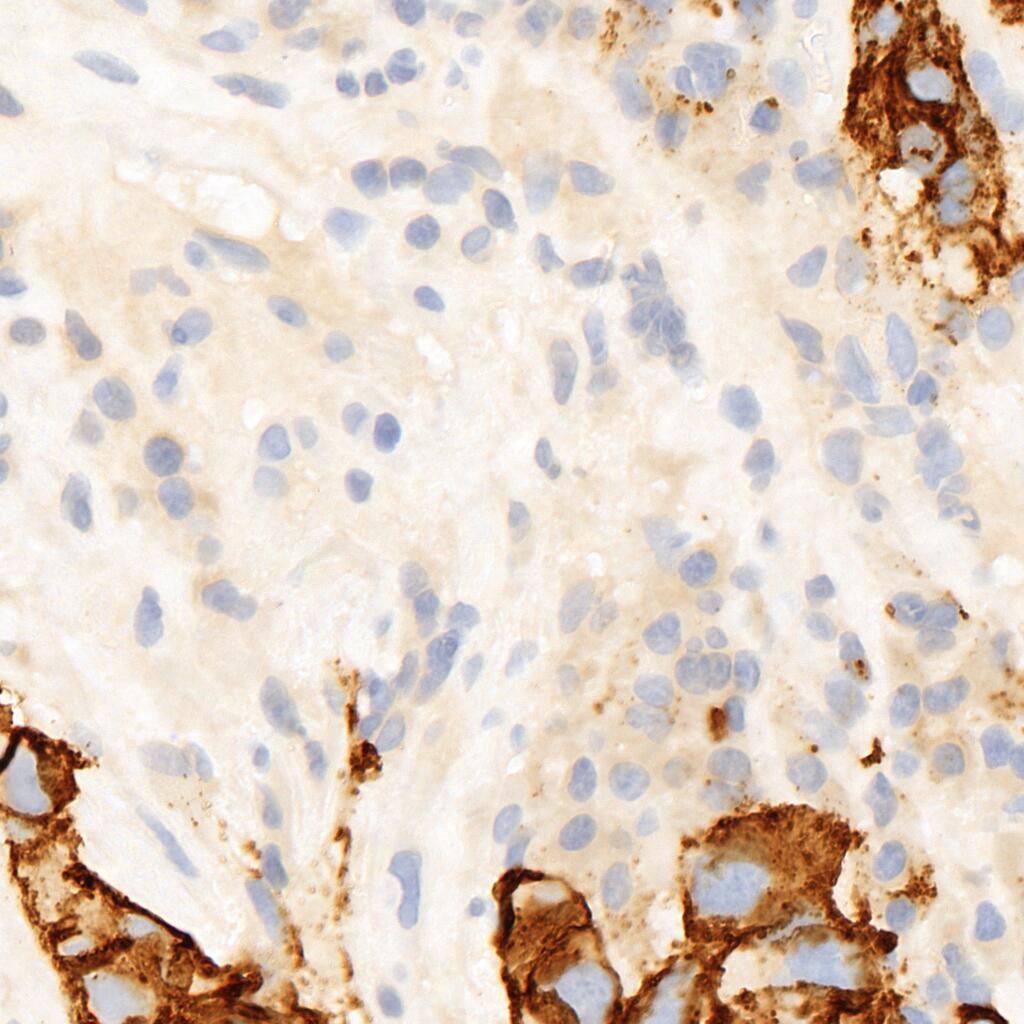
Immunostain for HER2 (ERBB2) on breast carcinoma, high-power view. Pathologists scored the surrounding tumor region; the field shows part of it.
HER2 score of the region: 3+
Interpretation: positive